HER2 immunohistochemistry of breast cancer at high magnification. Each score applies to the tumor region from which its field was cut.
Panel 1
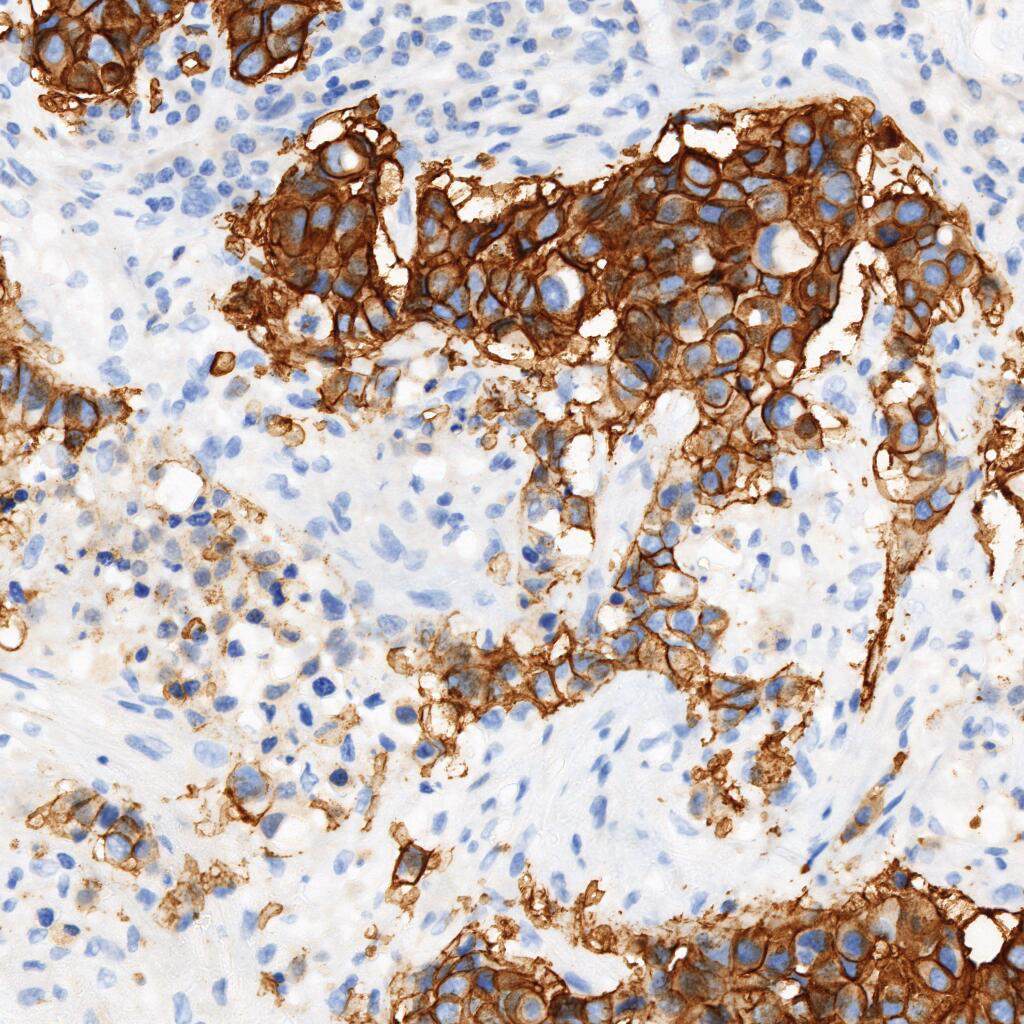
HER2 score of the region: 3+, positive. This score means strong, complete circumferential membrane staining in more than 10% of tumor cells.
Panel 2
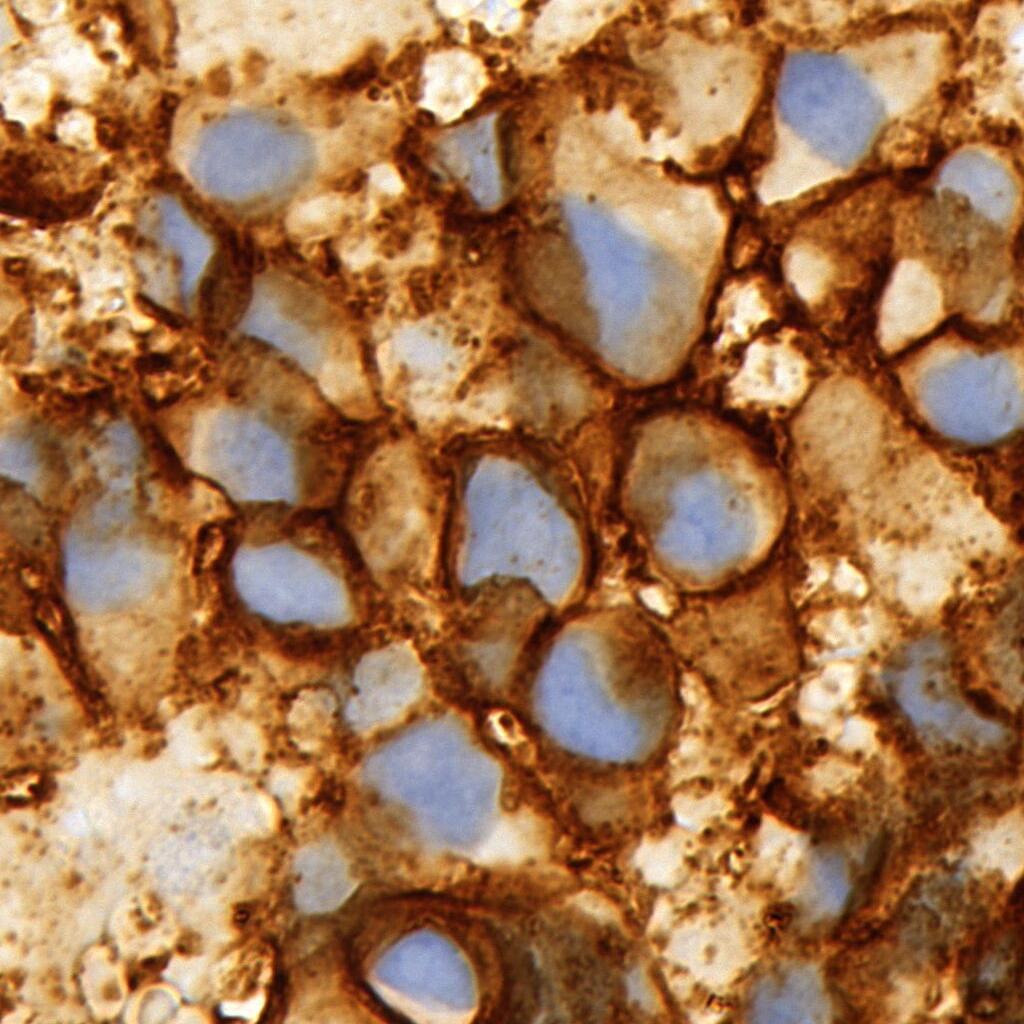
The region scores 3+, a score defined as intense, complete circumferential membrane staining in over 10% of tumor cells. The result is positive.
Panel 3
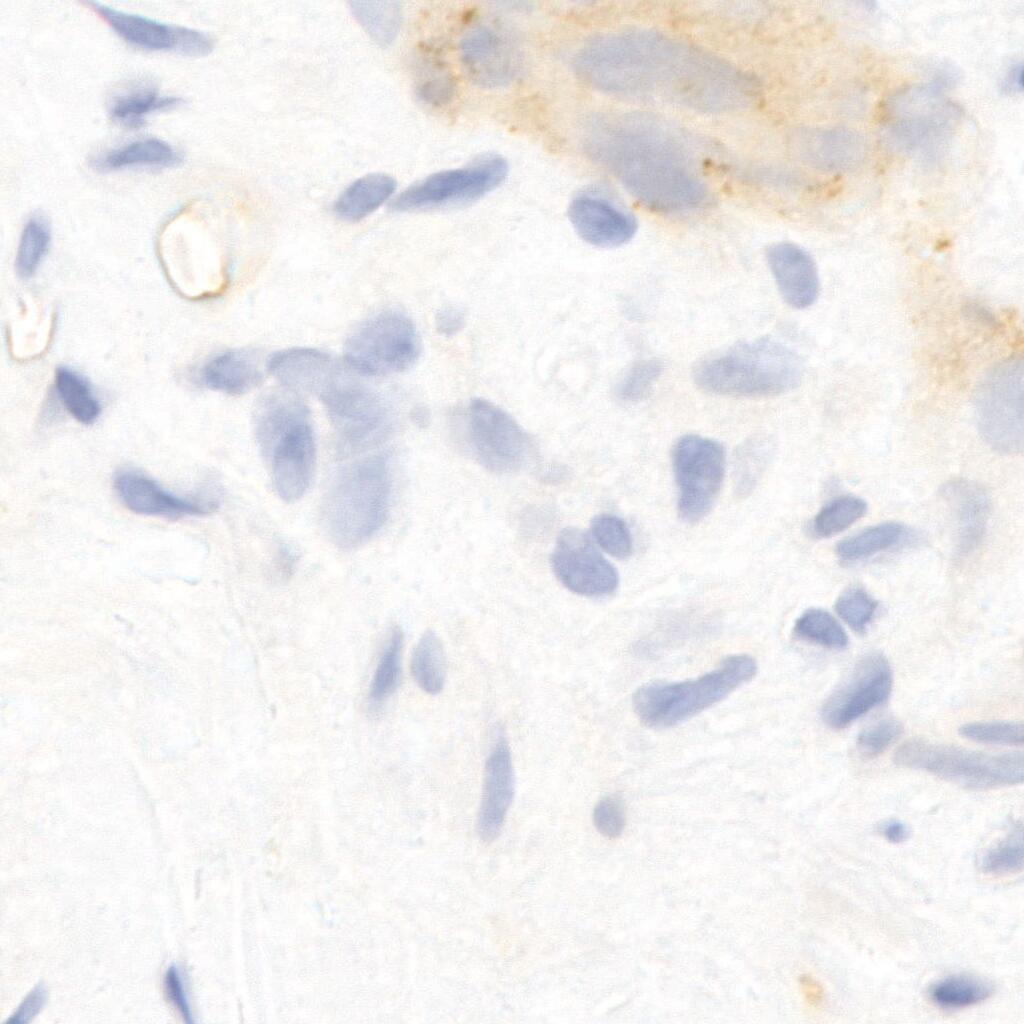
The region scores 1+, which is negative.
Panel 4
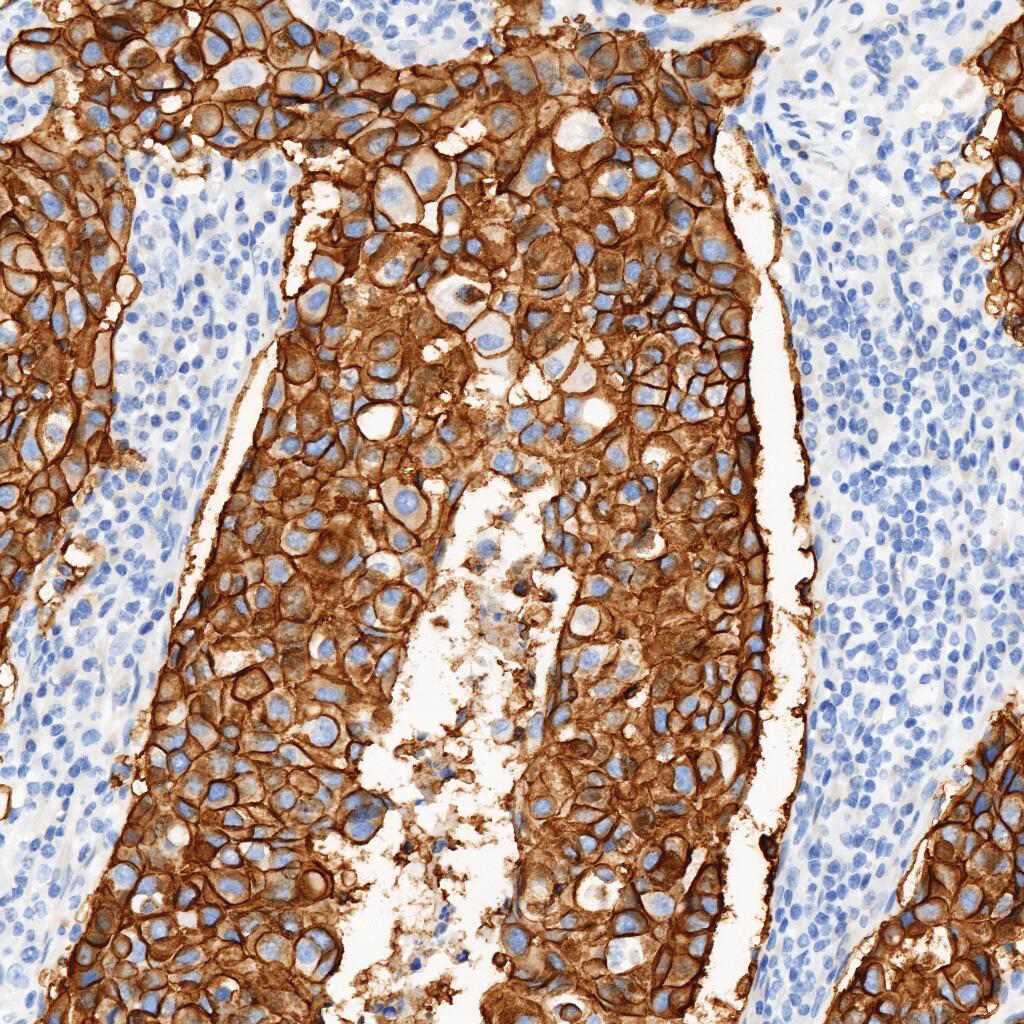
The region is positive for HER2 by immunohistochemistry (score 3+).